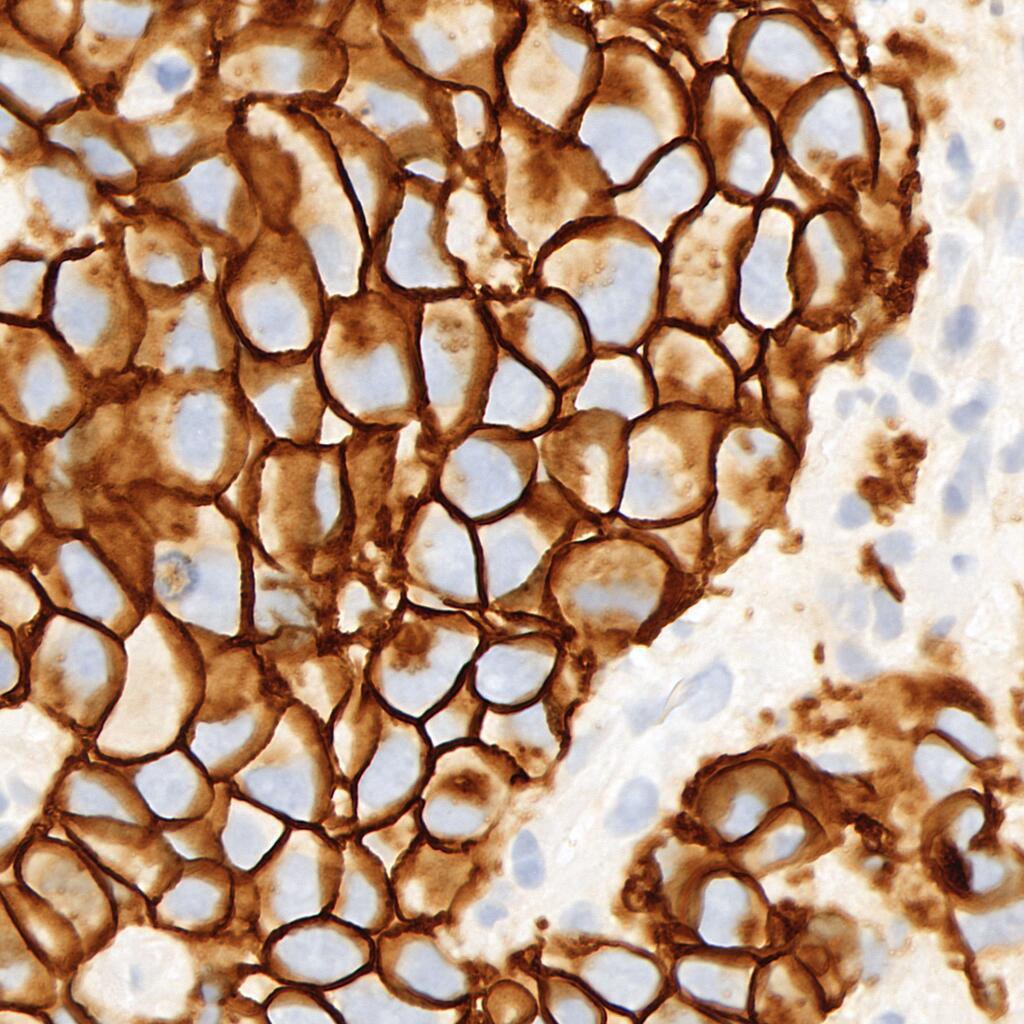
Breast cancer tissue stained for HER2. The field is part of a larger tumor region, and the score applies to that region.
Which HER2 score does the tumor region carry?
Region's HER2 IHC score: 3+, positive. A patient's HER2 score is read over the whole tumor, not one field.